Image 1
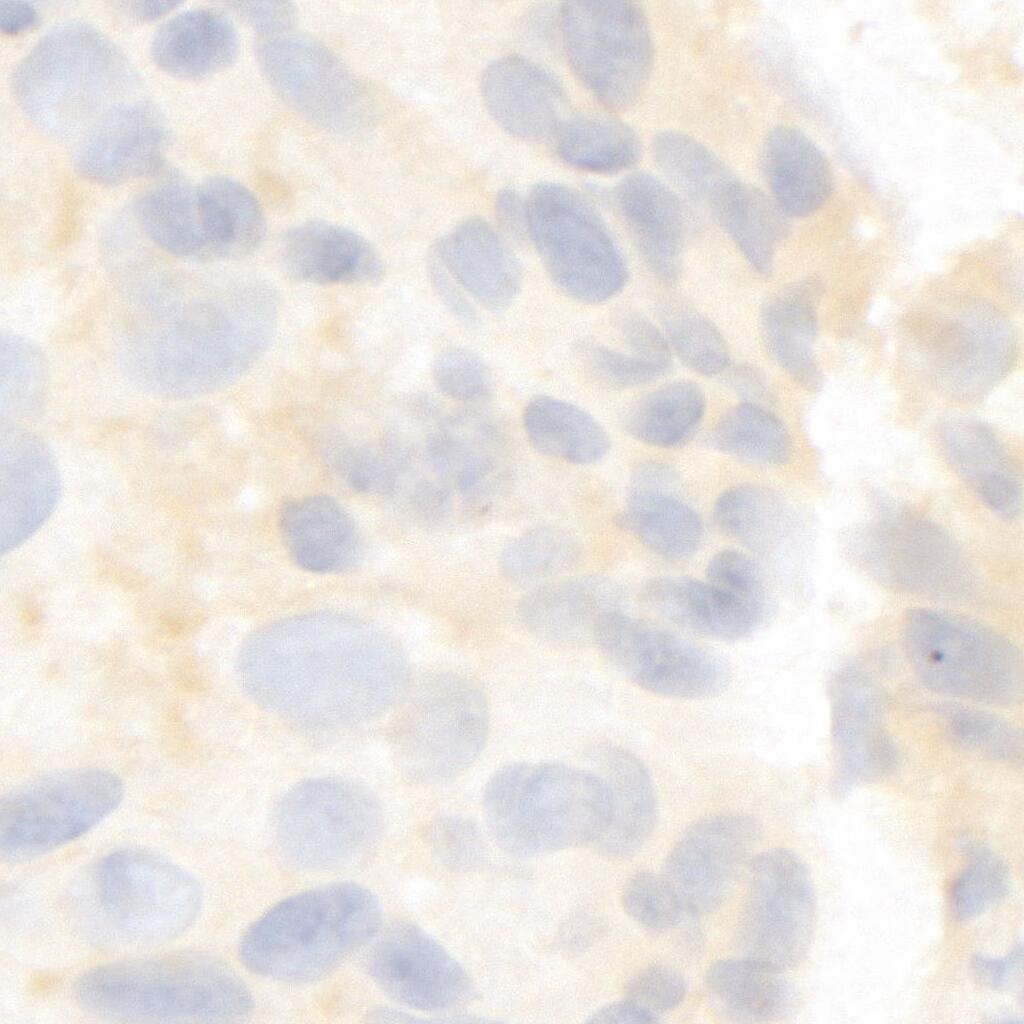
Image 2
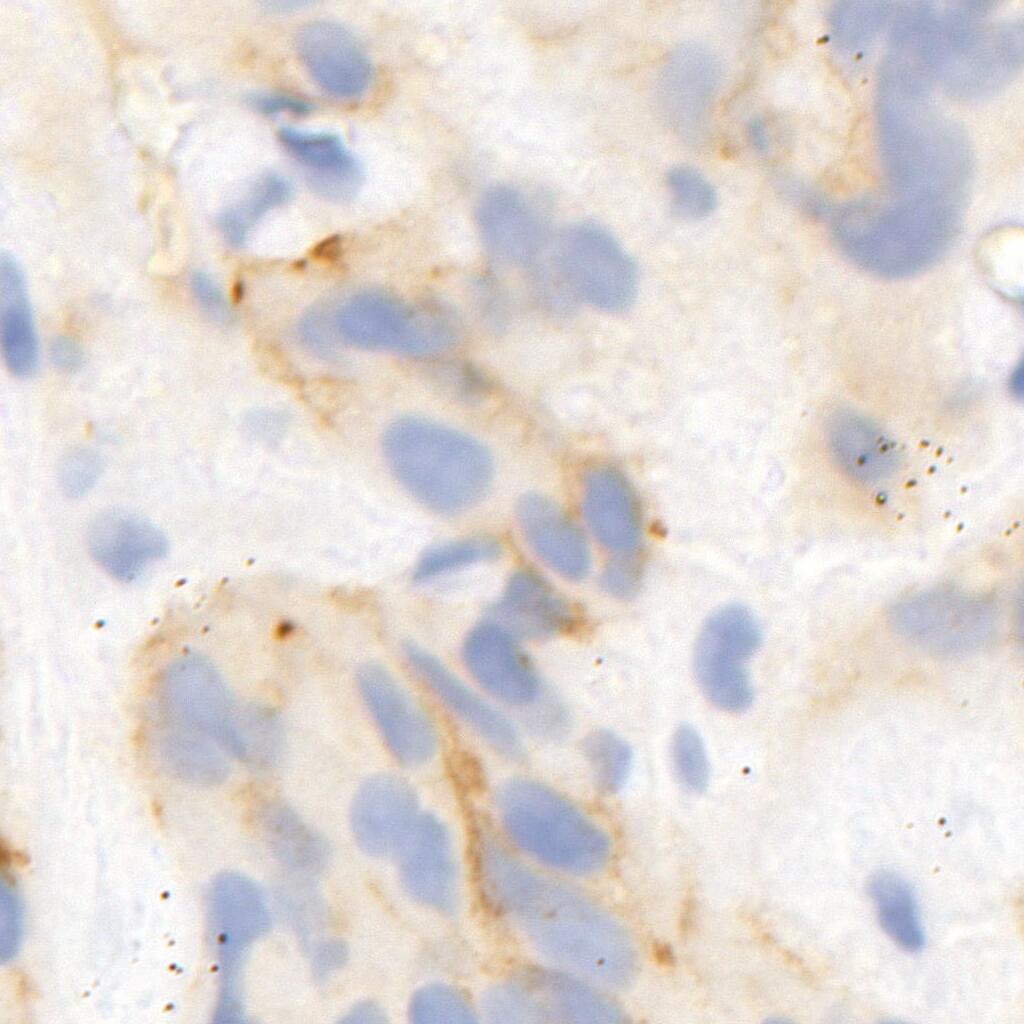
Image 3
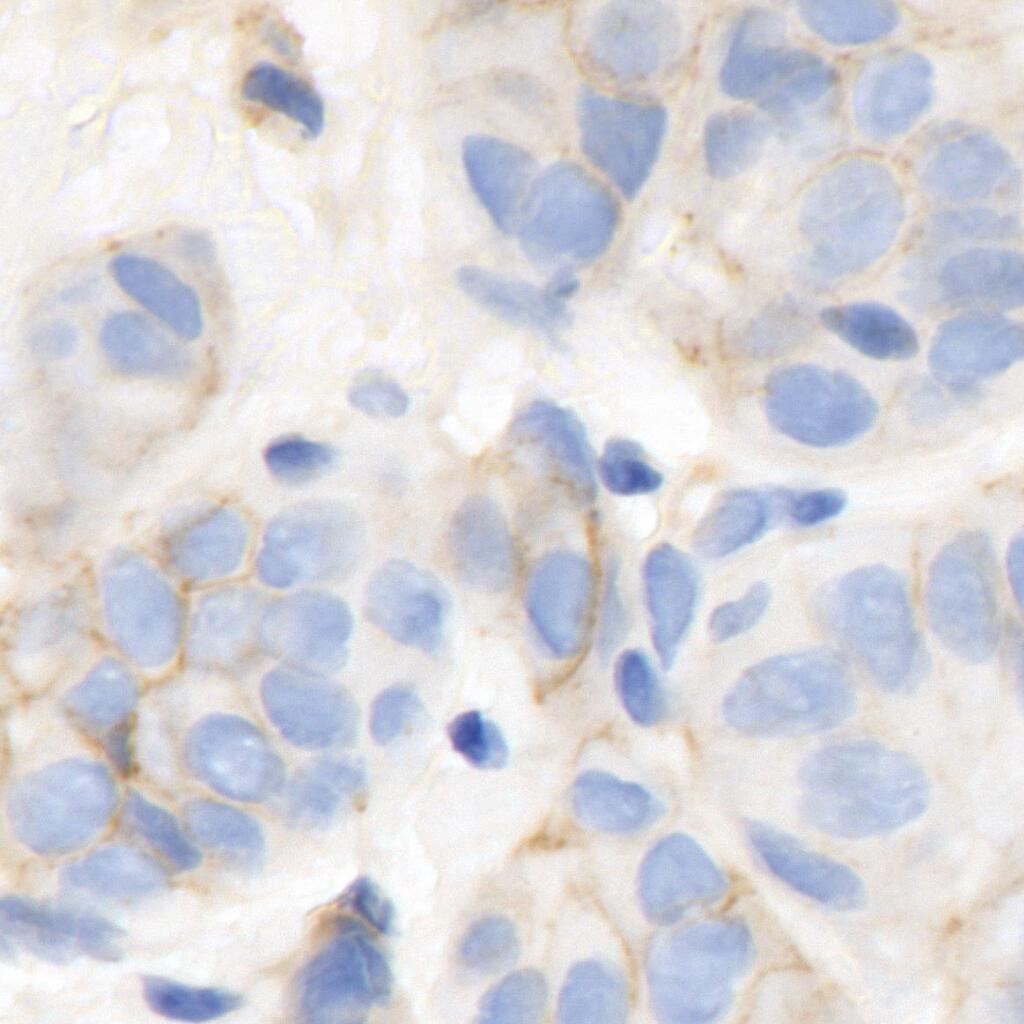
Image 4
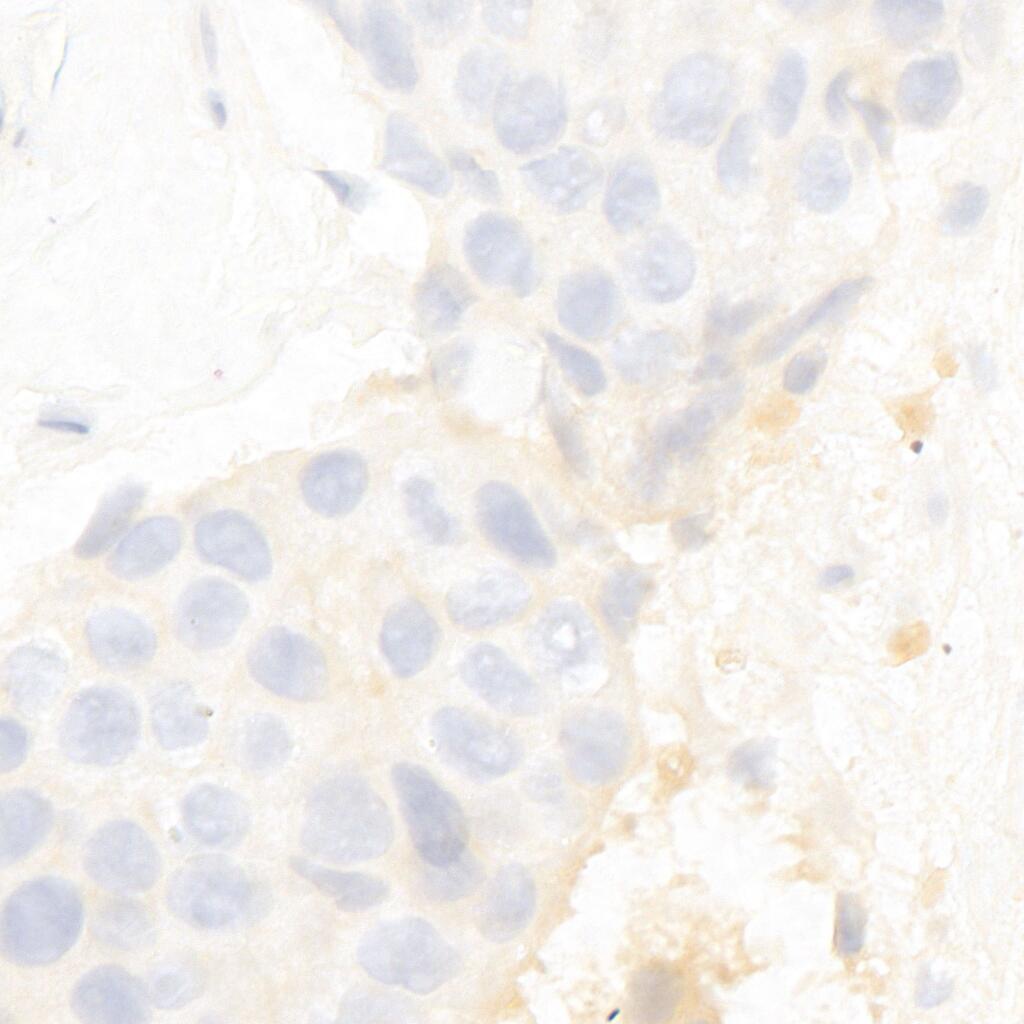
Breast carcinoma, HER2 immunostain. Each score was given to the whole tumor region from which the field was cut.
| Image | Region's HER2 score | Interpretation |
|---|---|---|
| 1 | 1+ | negative |
| 2 | 1+ | negative |
| 3 | 1+ | negative |
| 4 | 0 | negative |